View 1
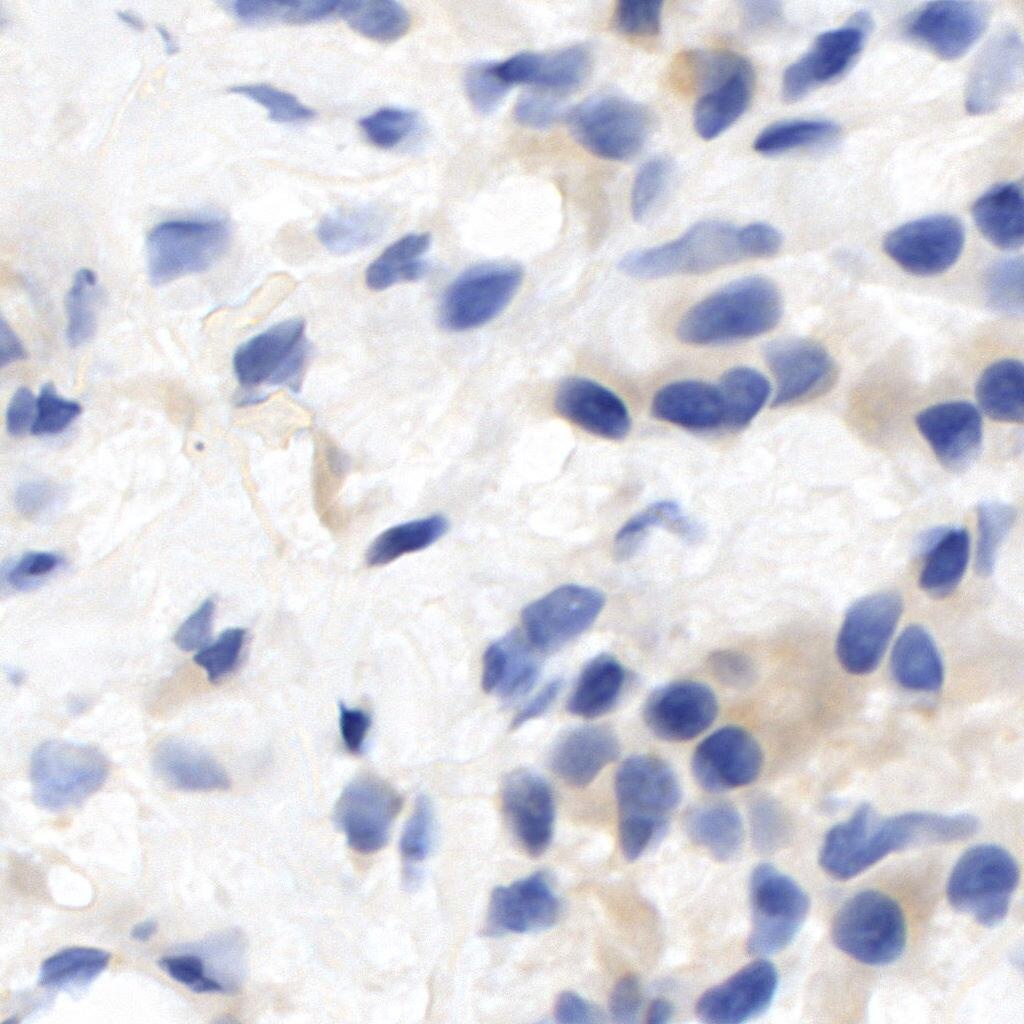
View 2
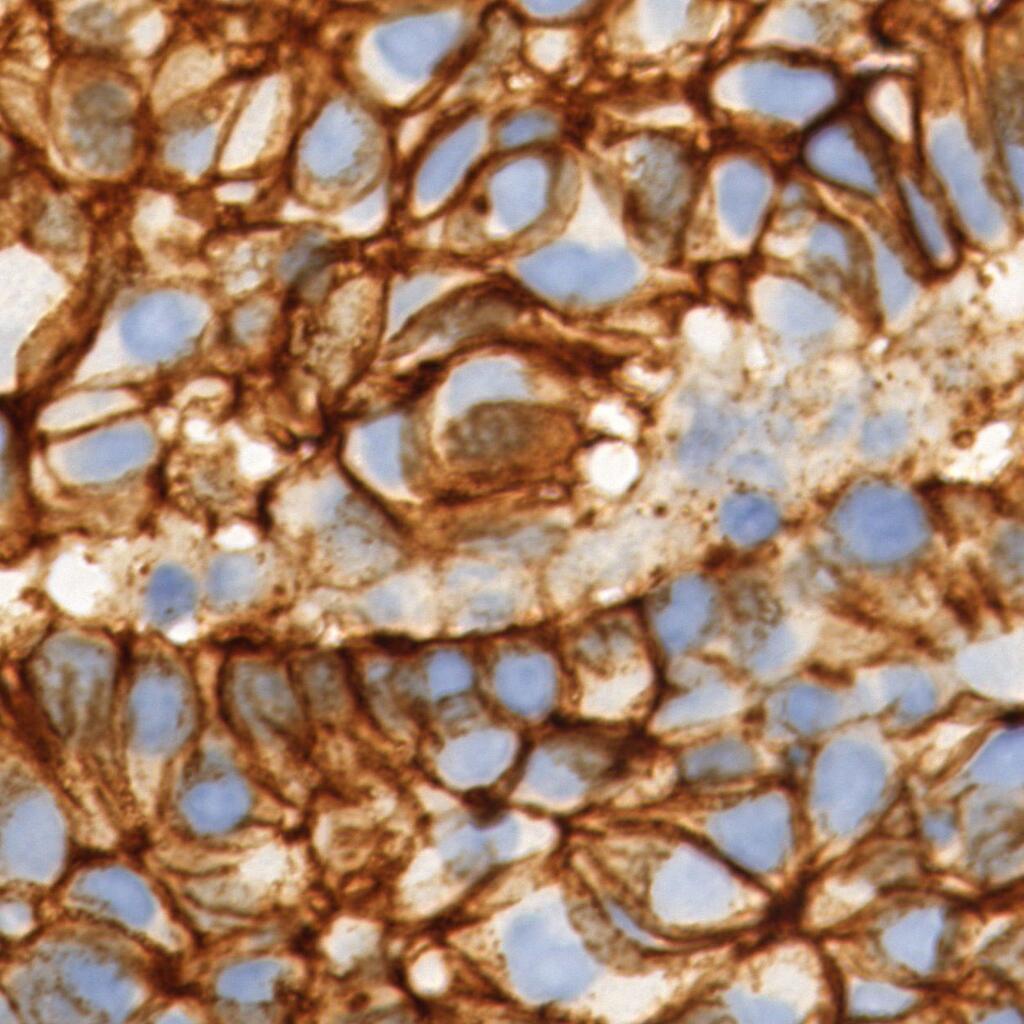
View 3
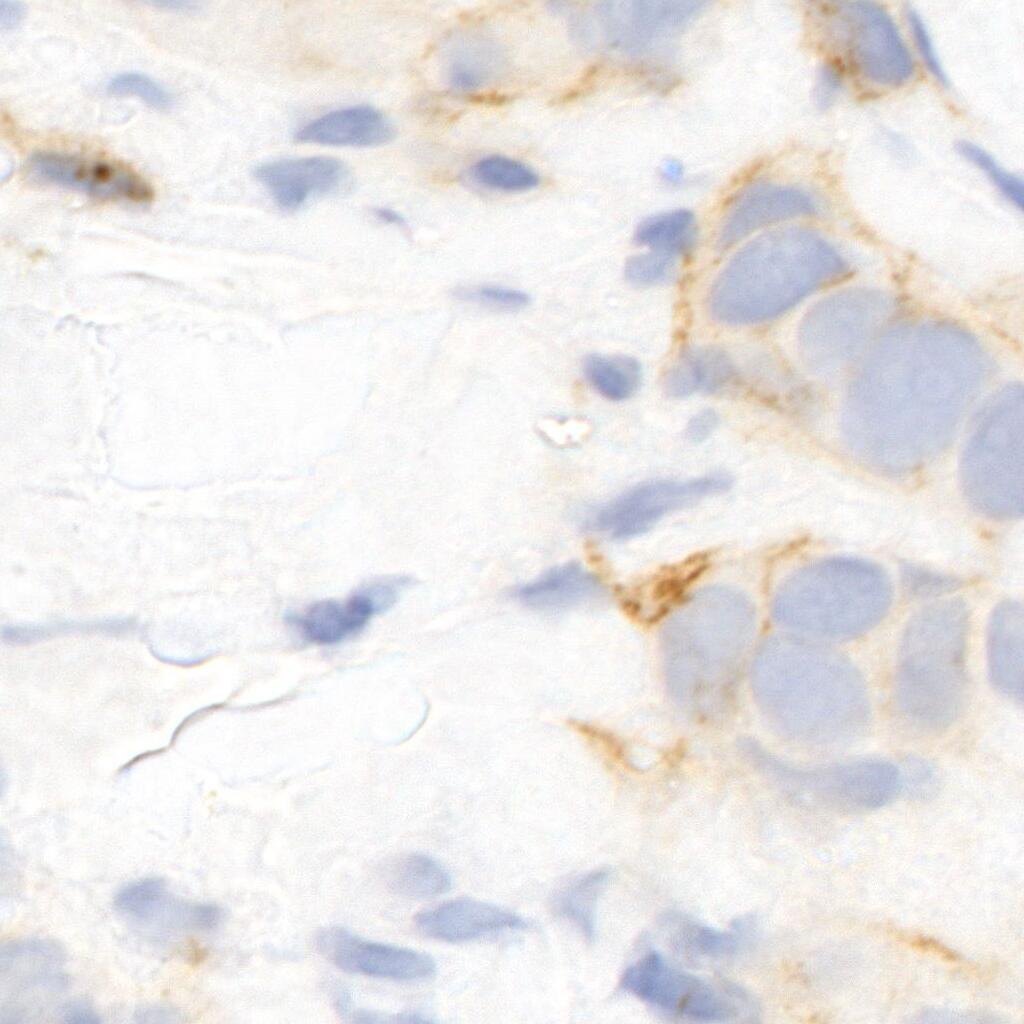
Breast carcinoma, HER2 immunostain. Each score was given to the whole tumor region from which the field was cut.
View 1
The region scores 0, which is negative.
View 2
The region is positive for HER2 by immunohistochemistry (score 3+).
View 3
The region is negative for HER2 by immunohistochemistry (score 1+).